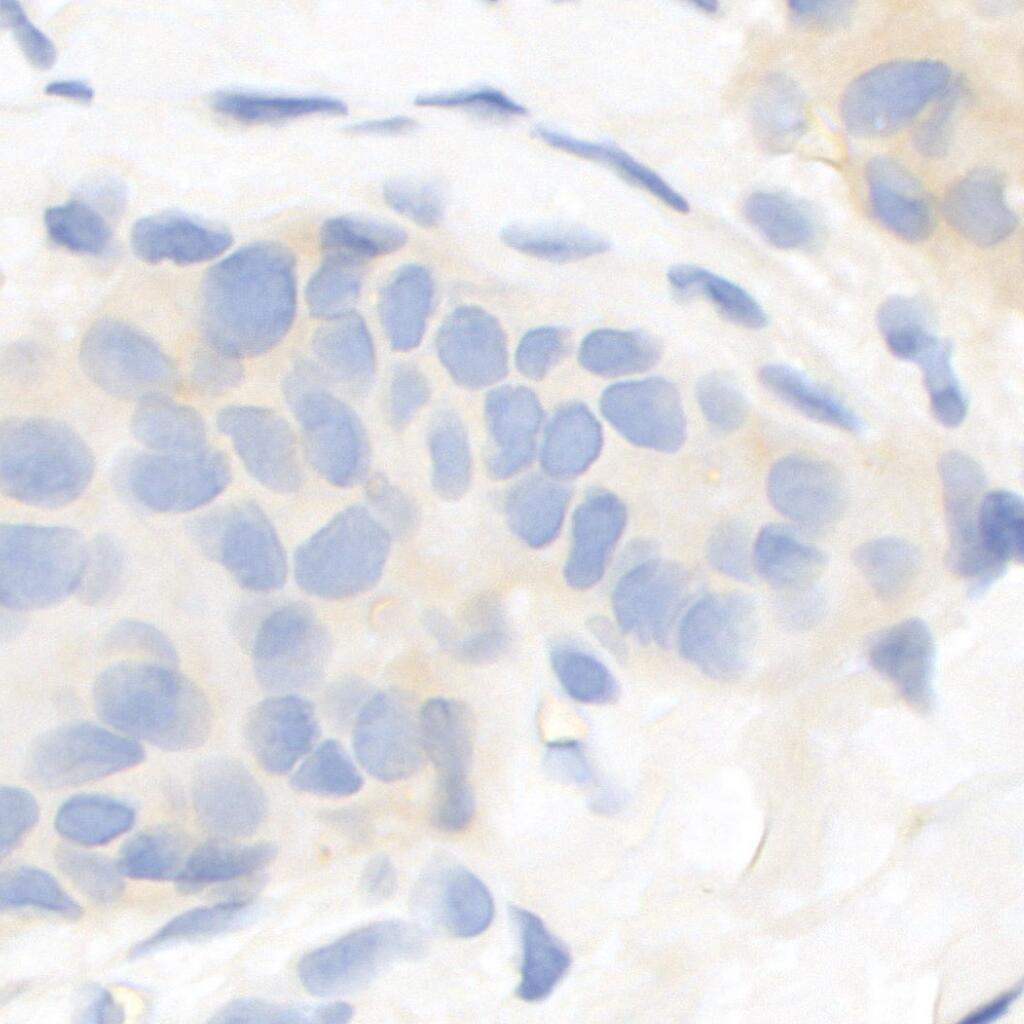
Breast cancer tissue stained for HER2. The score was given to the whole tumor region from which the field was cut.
Region's HER2 IHC score: 0 (negative).